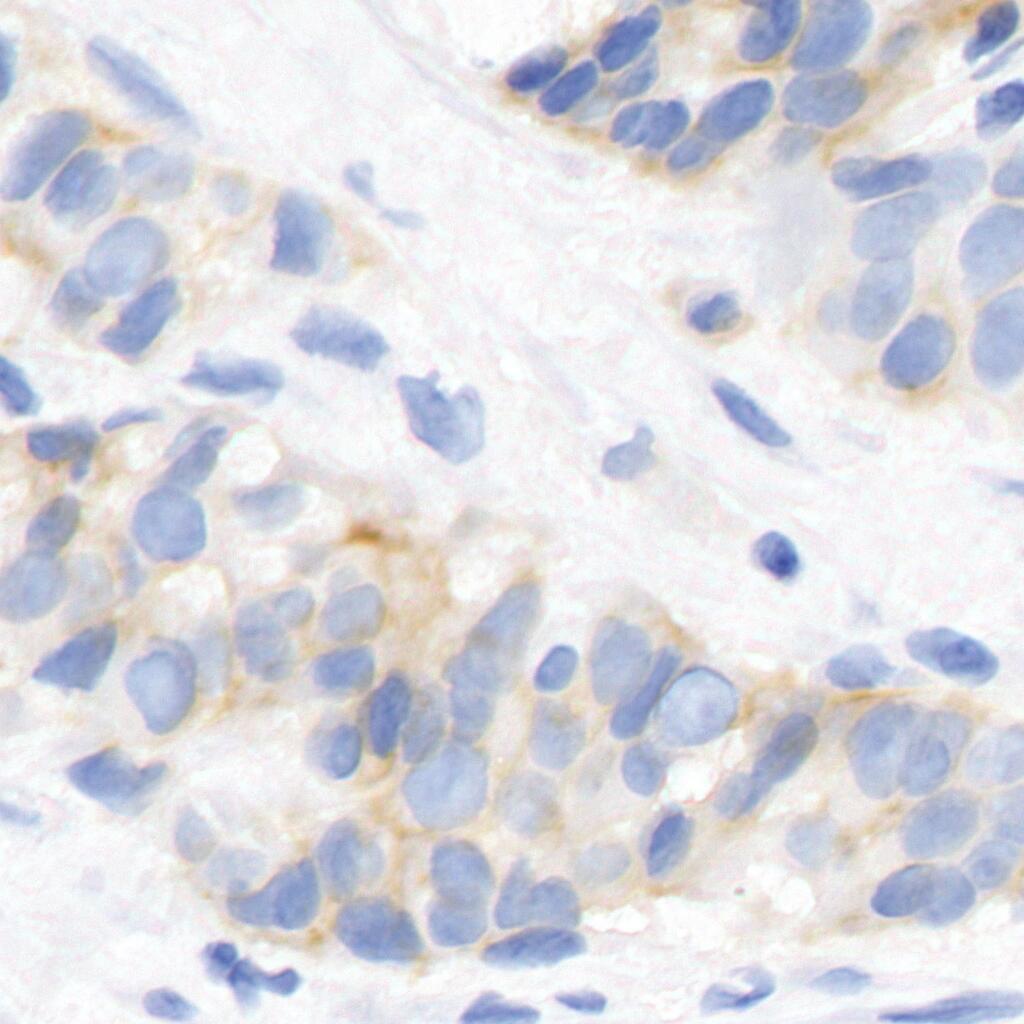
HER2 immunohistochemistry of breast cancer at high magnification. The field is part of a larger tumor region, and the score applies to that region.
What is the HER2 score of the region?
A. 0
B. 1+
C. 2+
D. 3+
B. 1+